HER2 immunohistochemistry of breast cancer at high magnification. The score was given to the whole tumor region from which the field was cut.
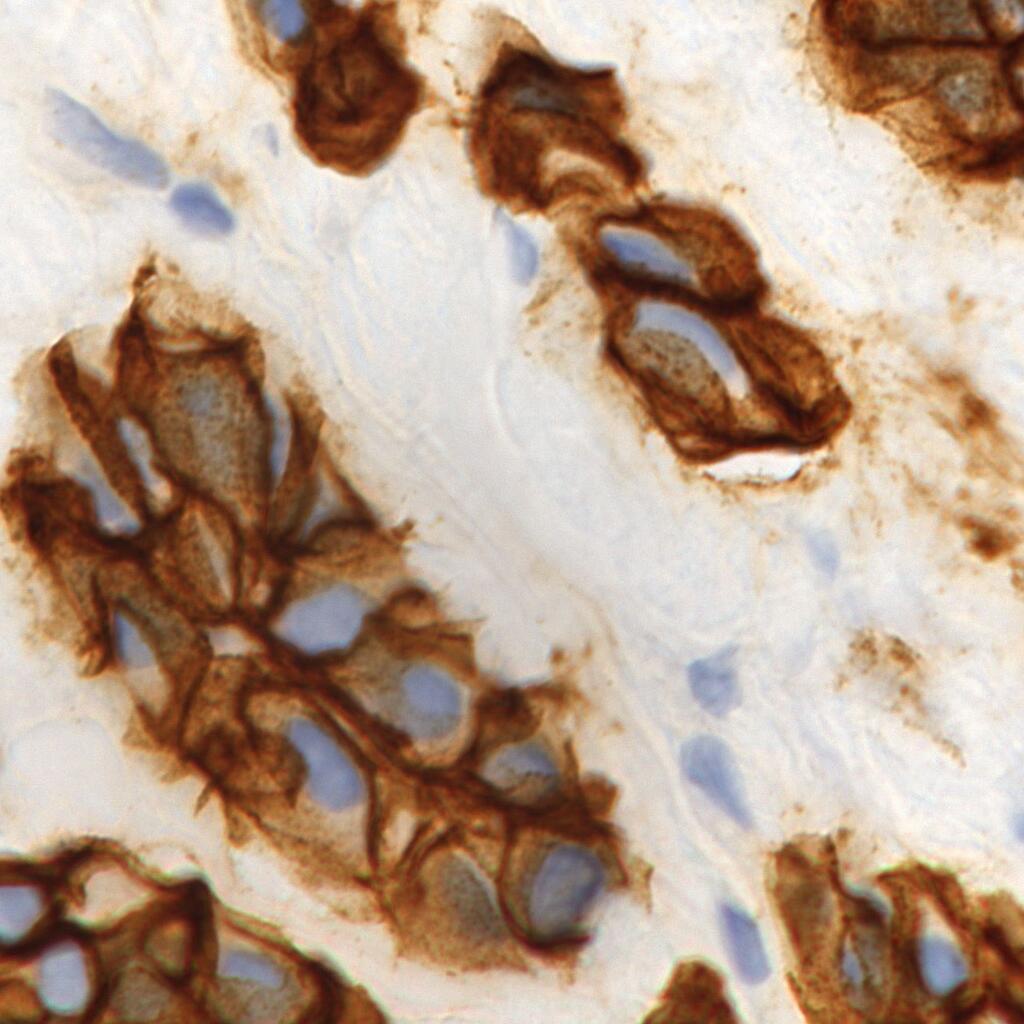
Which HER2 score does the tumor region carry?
IHC score of the tumor region: 3+, positive.